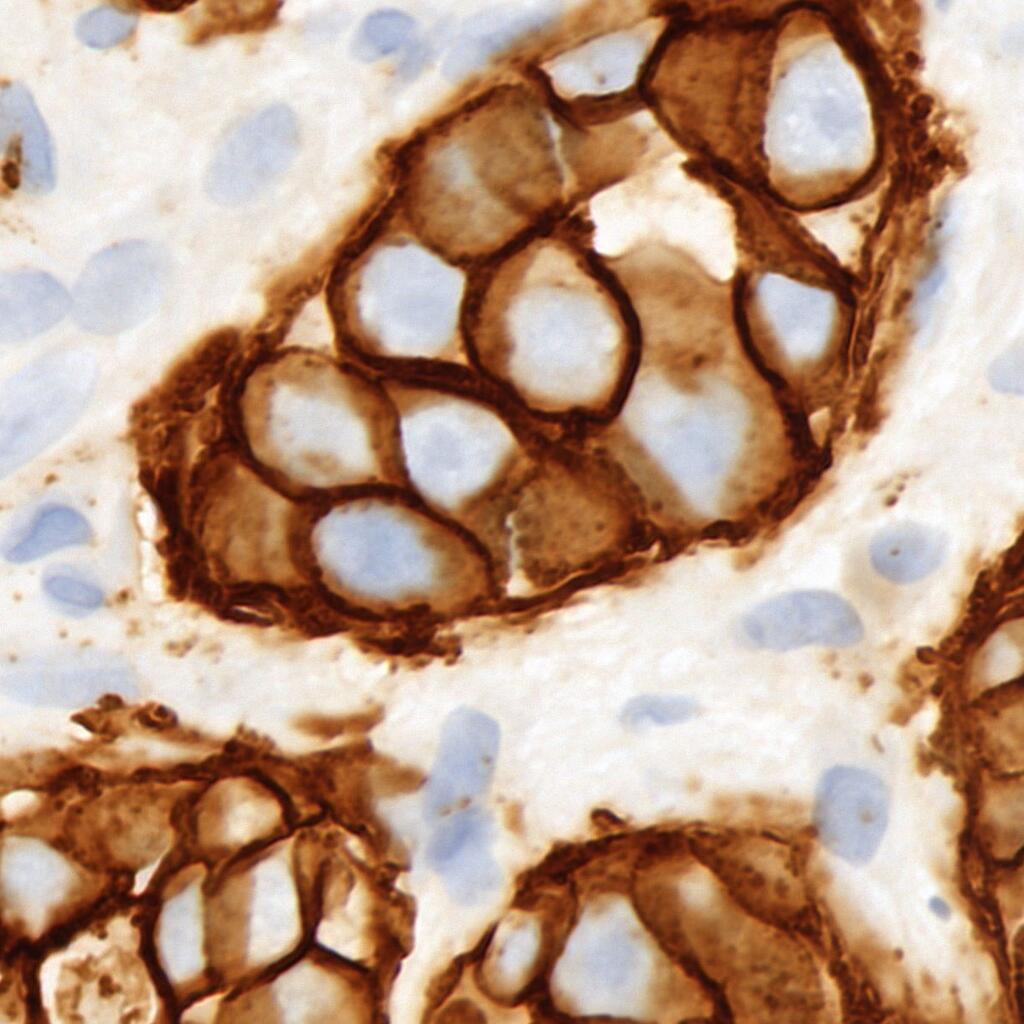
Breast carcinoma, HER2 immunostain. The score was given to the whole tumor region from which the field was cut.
{"region_her2_score": "3+", "interpretation": "positive"}